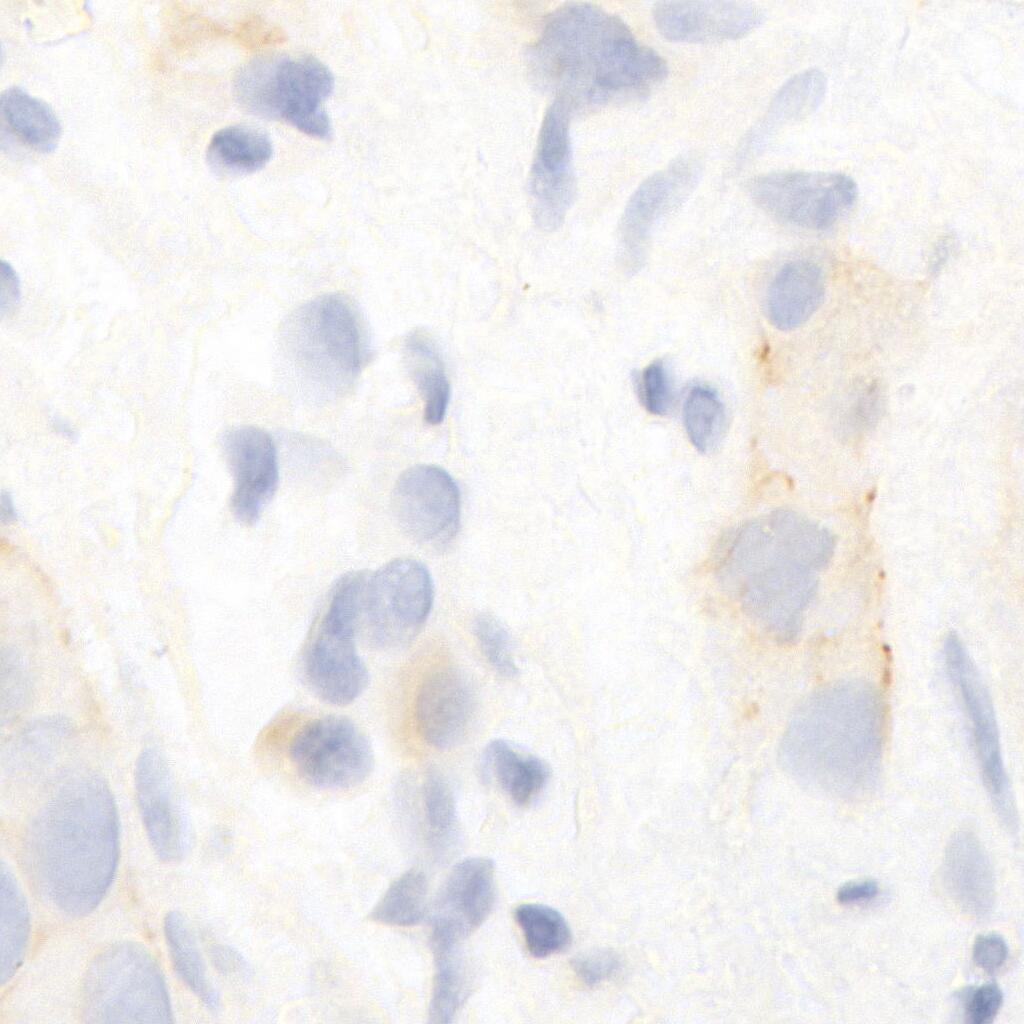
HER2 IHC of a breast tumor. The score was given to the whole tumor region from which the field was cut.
The region is negative for HER2 by immunohistochemistry (score 1+).